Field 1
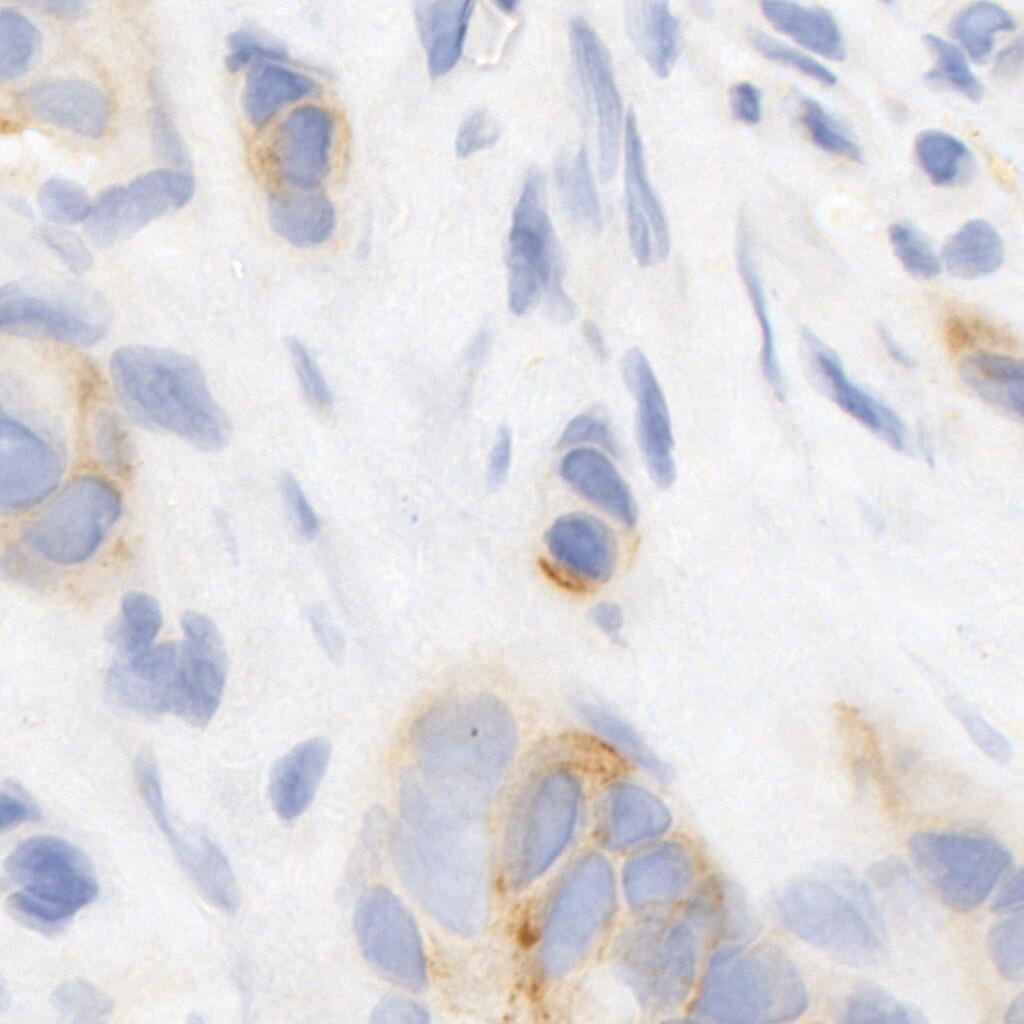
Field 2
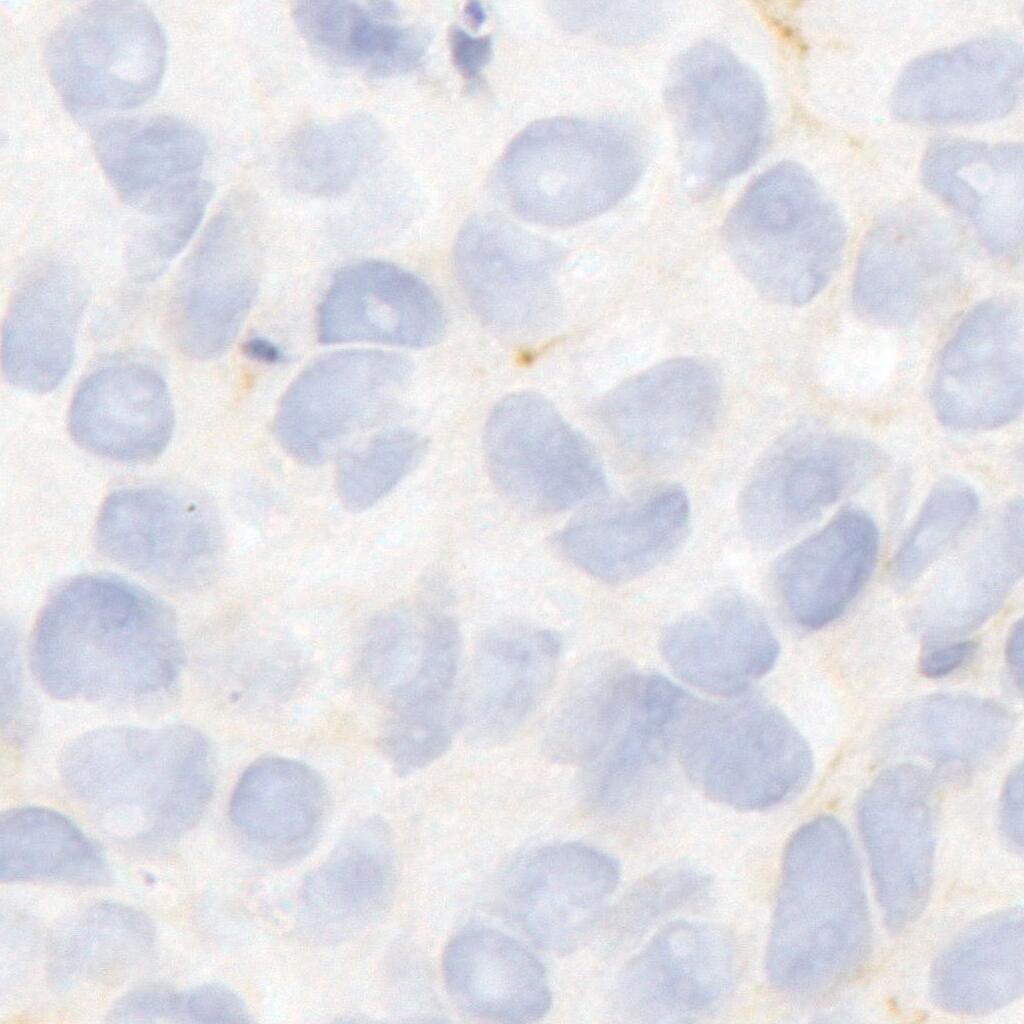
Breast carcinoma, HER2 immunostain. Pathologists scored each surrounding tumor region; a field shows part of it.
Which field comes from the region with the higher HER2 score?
The region of Field 1 (1+) scores higher than the region of Field 2 (0).
Field 1: negative.
Field 2: negative.